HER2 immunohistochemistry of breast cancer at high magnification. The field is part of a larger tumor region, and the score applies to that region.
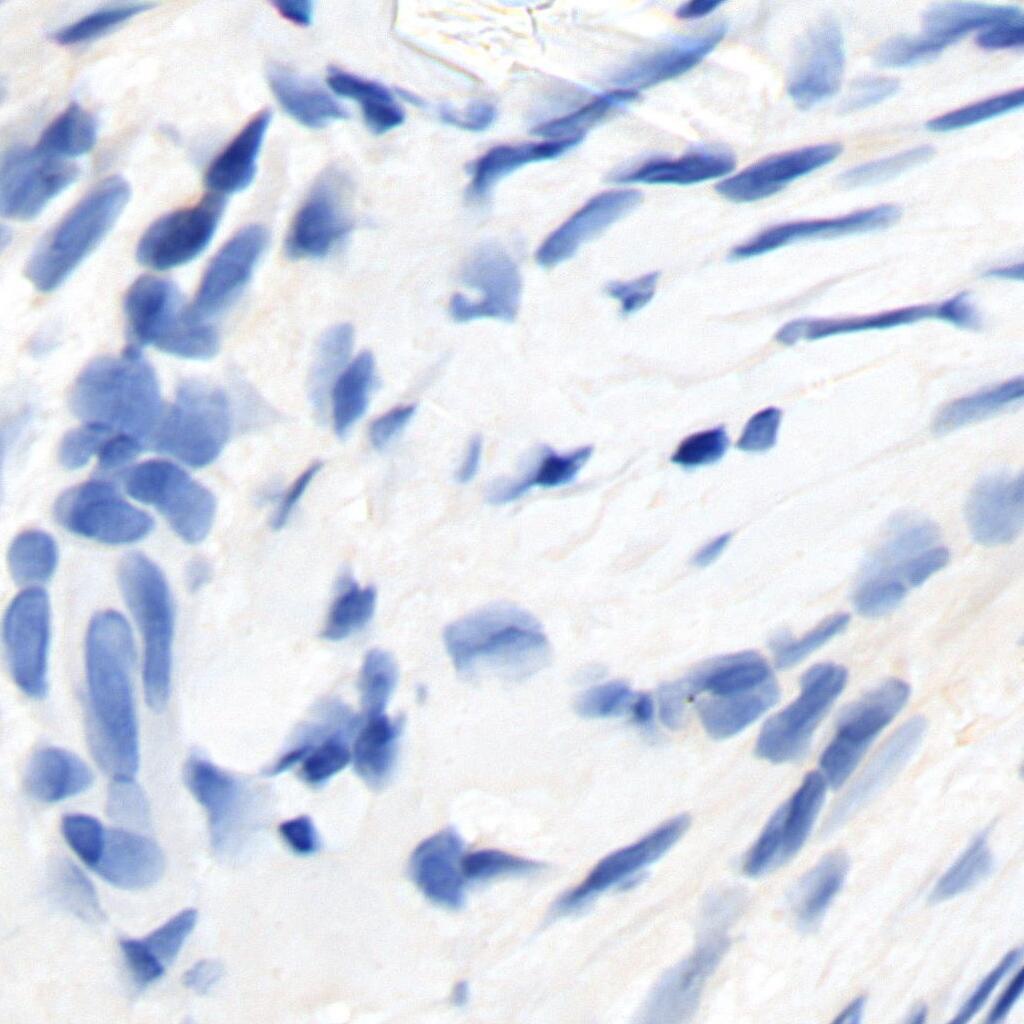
Region's HER2 IHC score: 0
Interpretation: negative